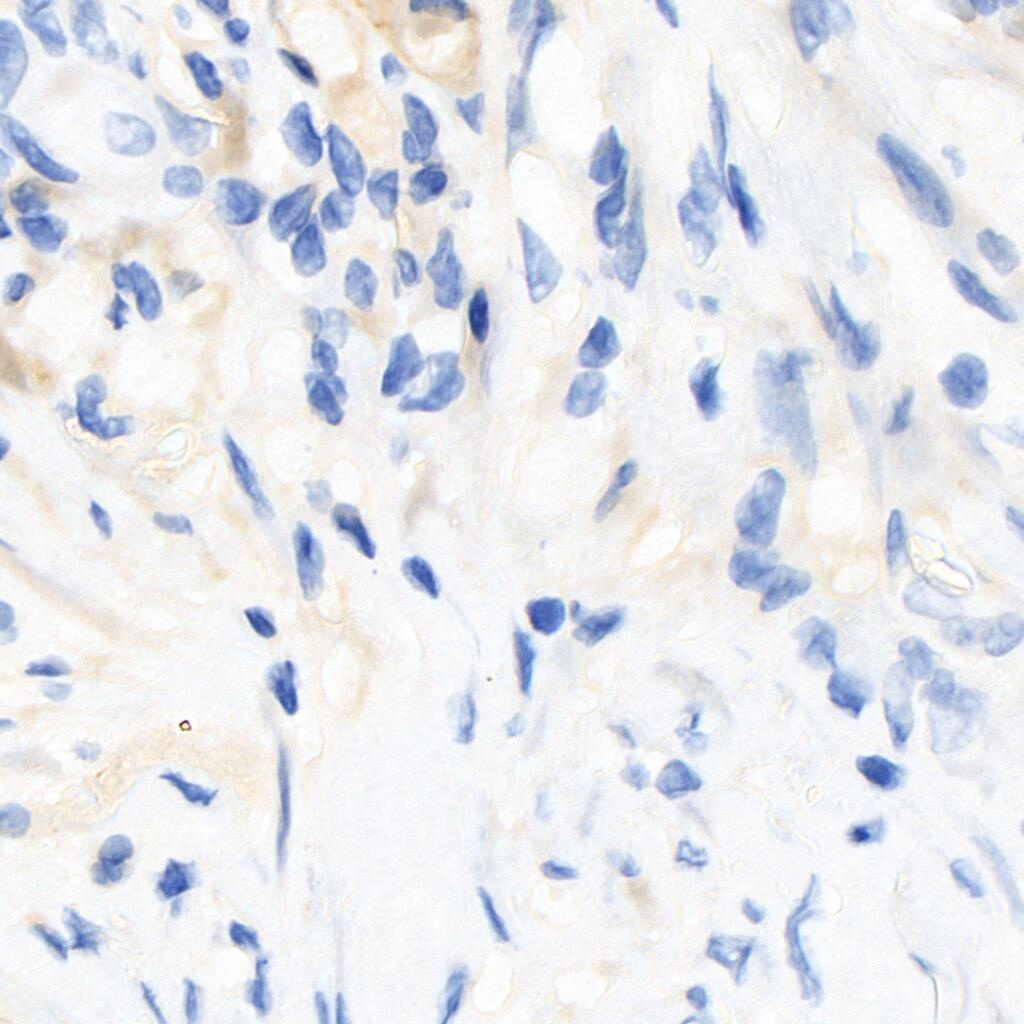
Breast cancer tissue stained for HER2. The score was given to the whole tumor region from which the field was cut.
The region is negative for HER2 by immunohistochemistry (score 0).